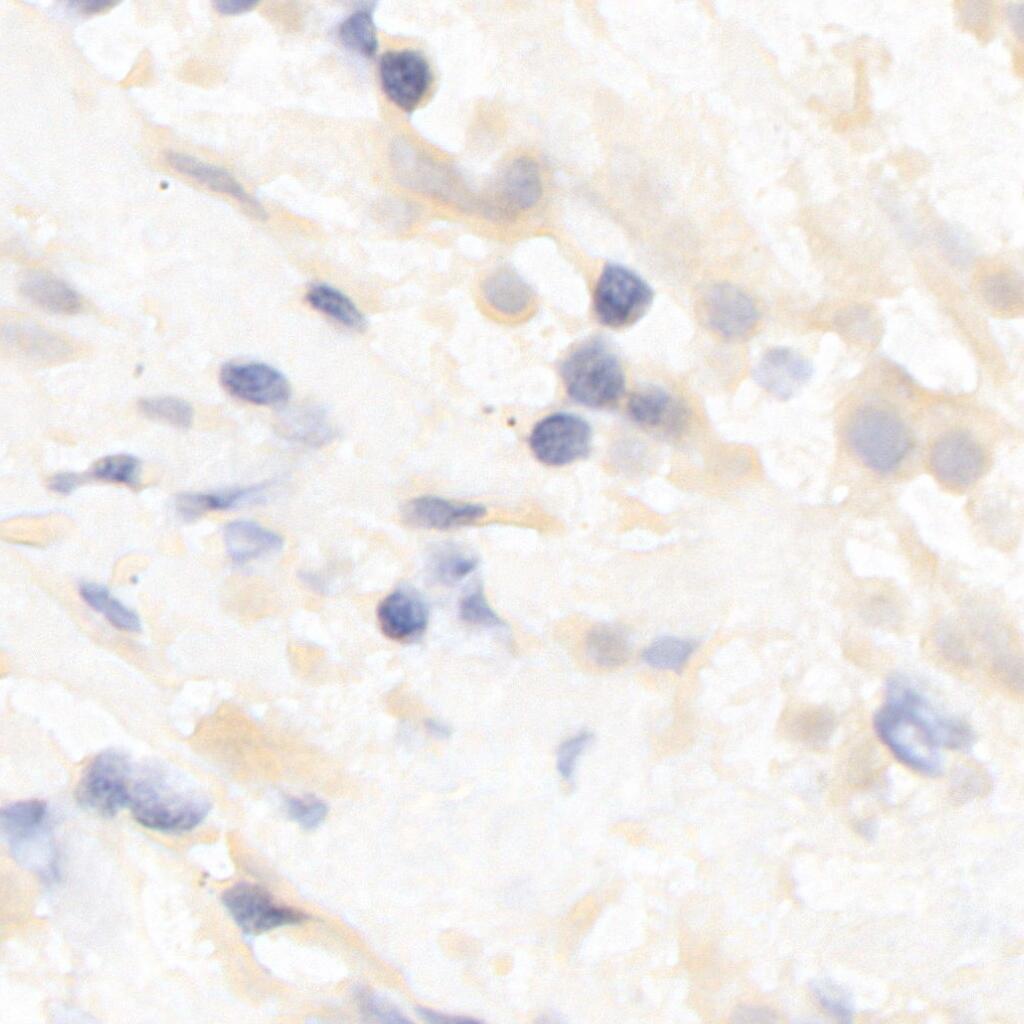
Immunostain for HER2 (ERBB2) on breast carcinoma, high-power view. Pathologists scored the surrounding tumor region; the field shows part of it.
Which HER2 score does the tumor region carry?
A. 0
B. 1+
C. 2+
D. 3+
A. 0